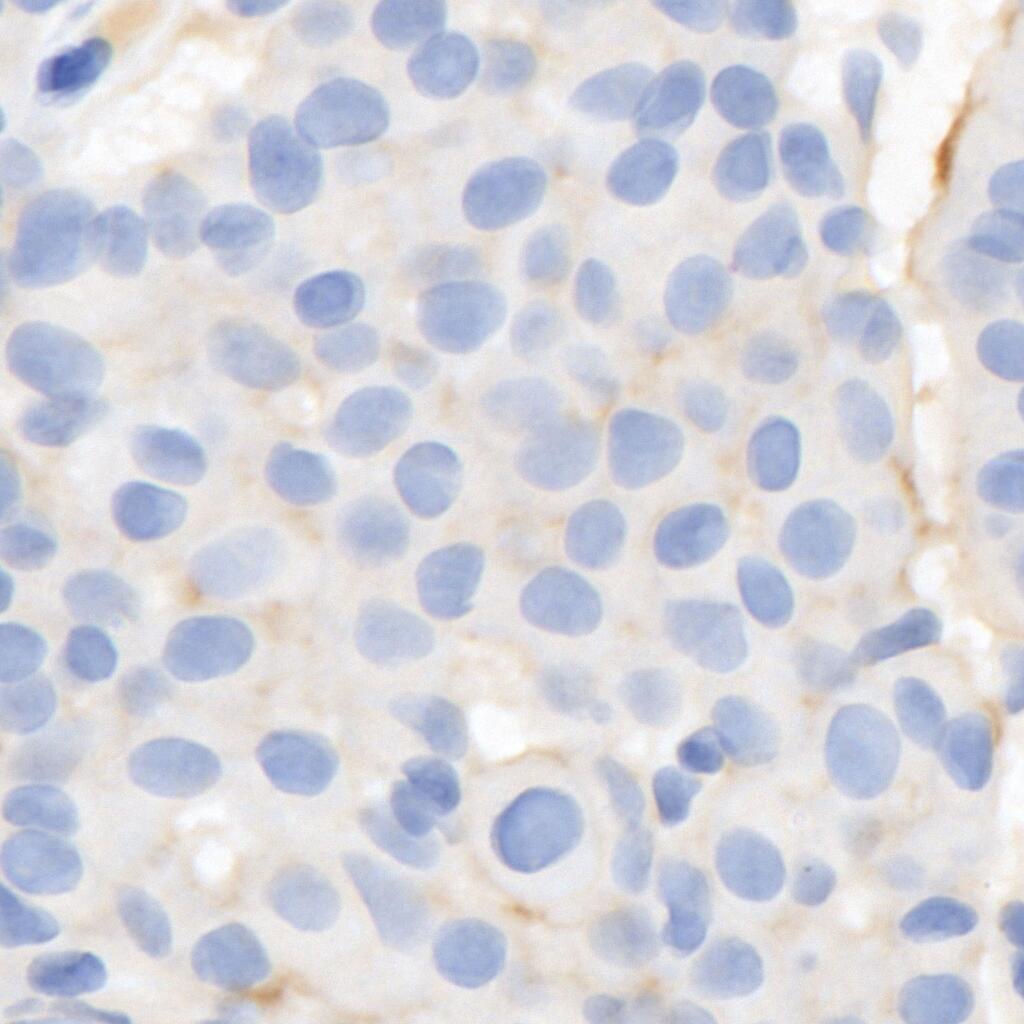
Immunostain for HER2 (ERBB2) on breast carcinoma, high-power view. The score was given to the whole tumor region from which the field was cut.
The region scores 0, which is negative.